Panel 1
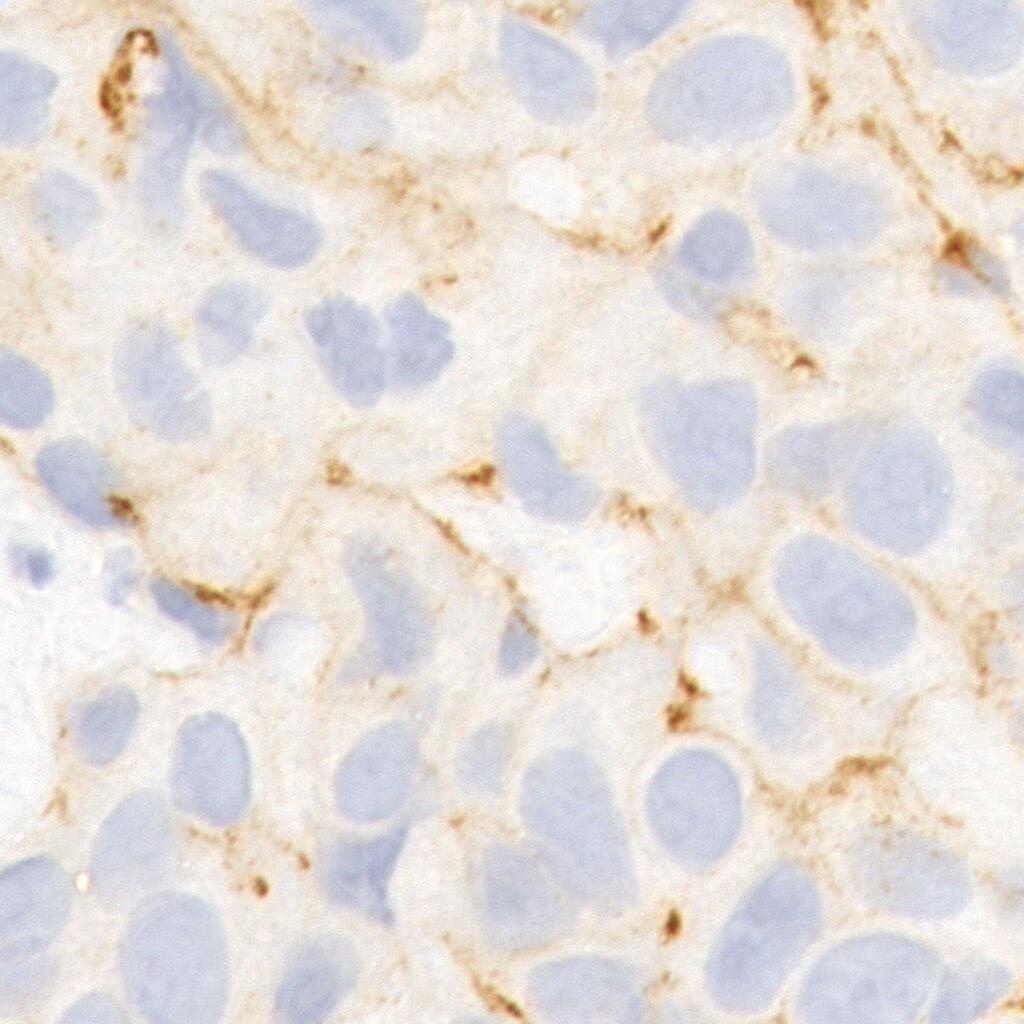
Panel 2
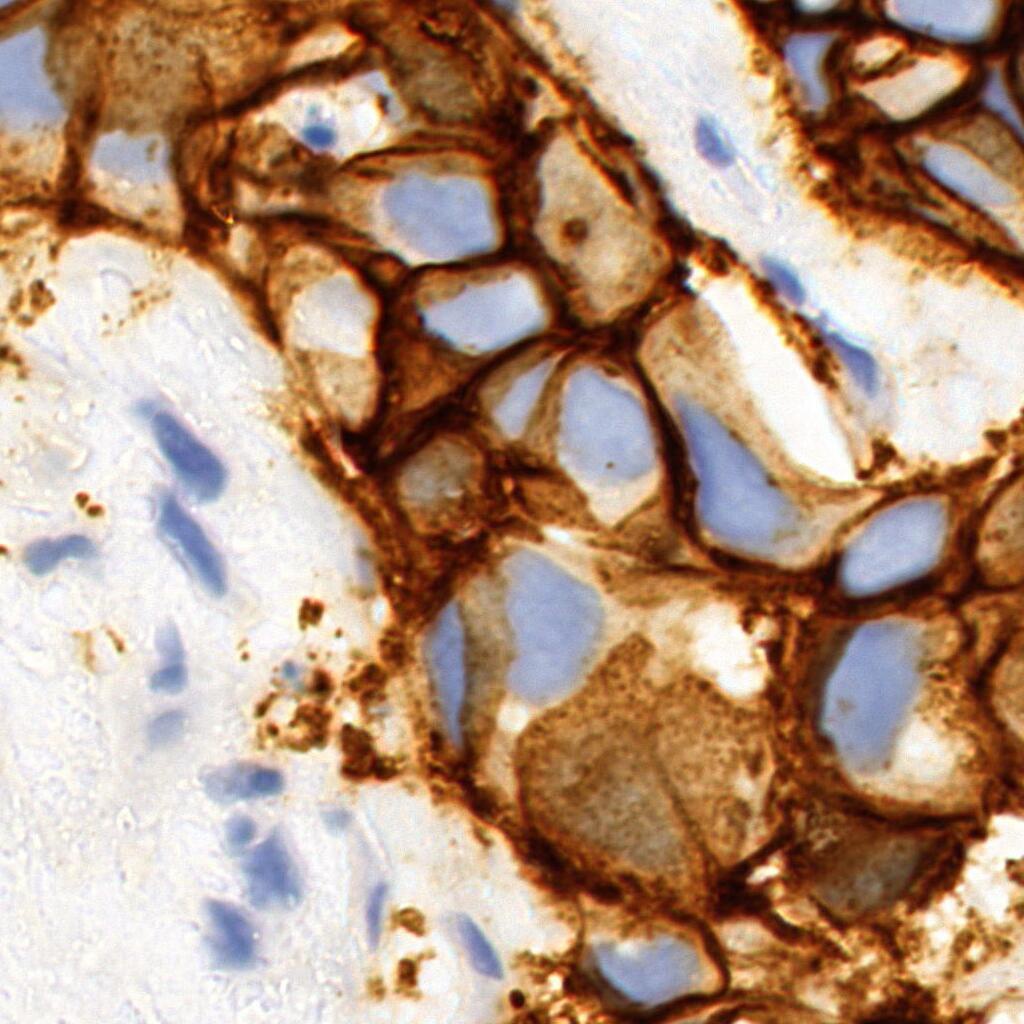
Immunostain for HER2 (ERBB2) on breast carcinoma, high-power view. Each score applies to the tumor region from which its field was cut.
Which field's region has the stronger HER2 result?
The region of Panel 2 (3+) scores higher than the region of Panel 1 (1+).
Panel 1: negative.
Panel 2: positive.